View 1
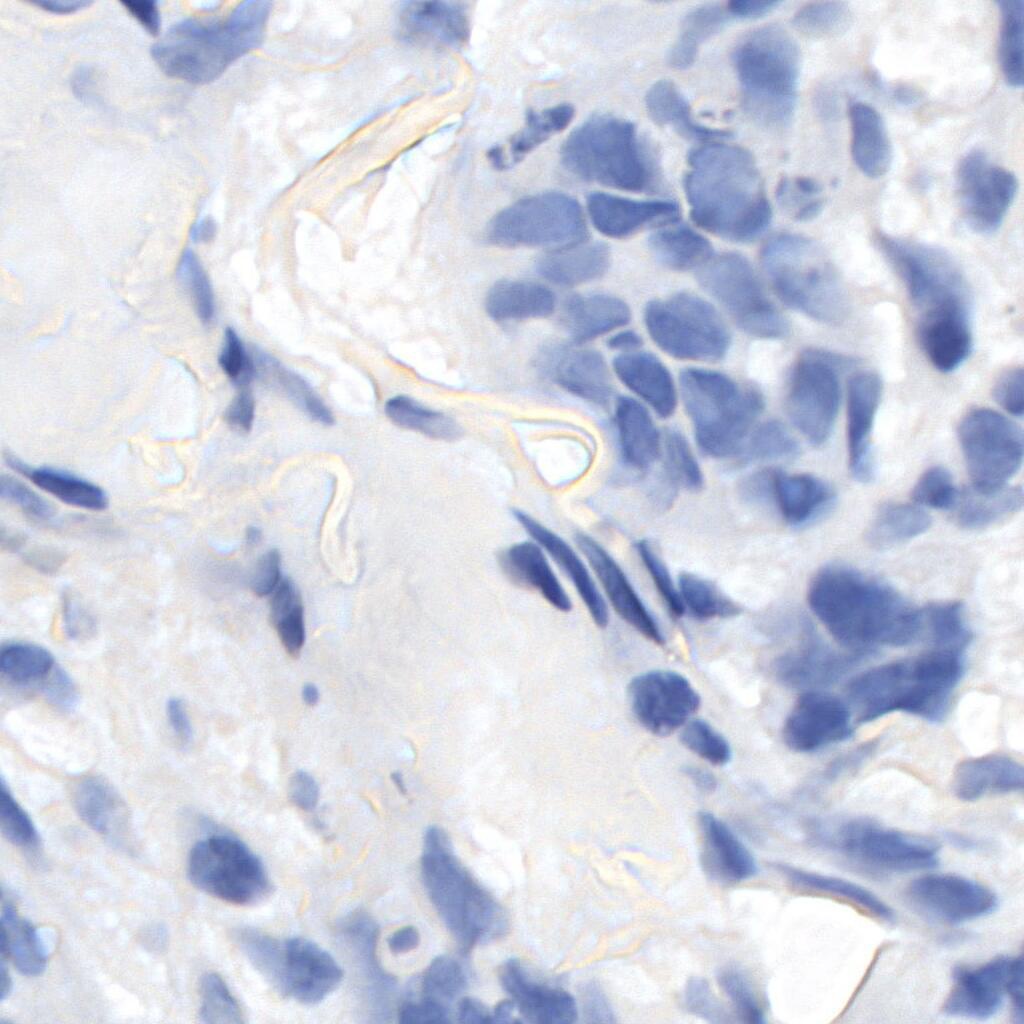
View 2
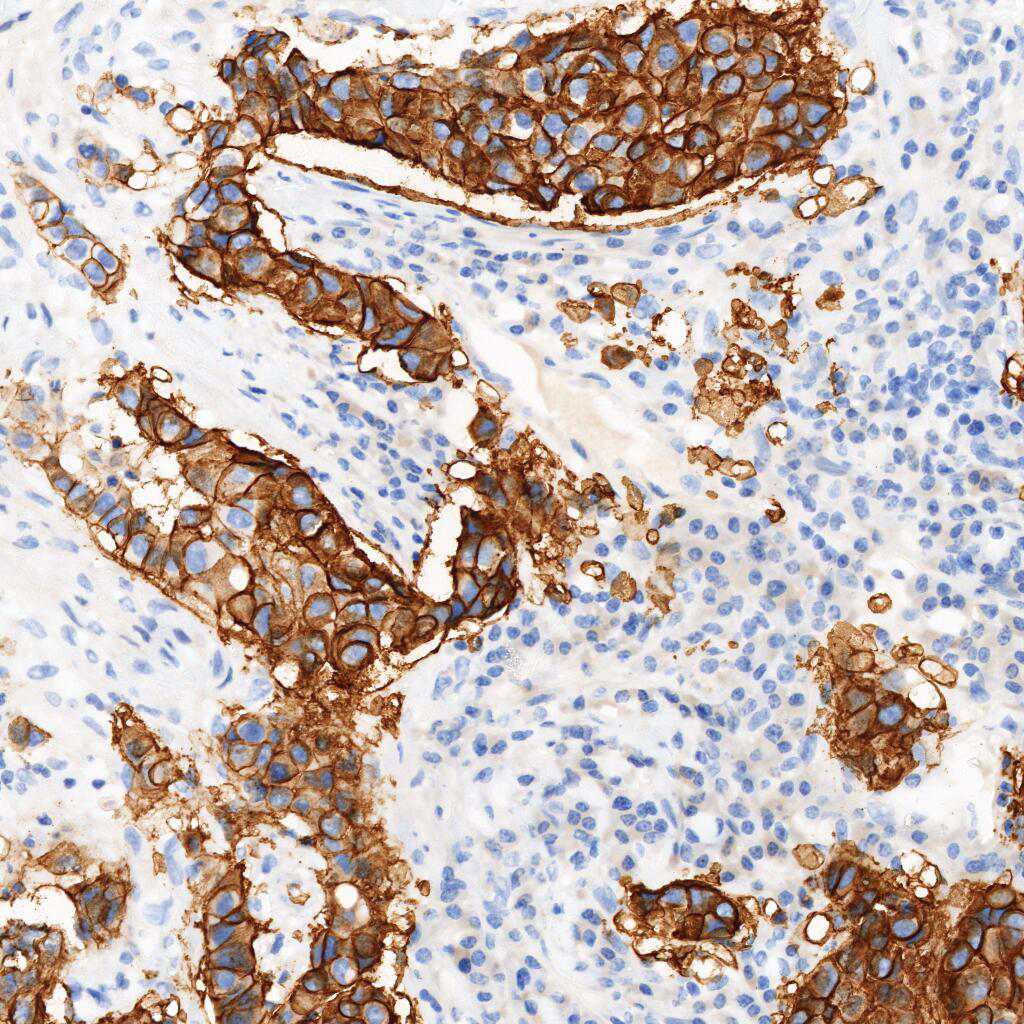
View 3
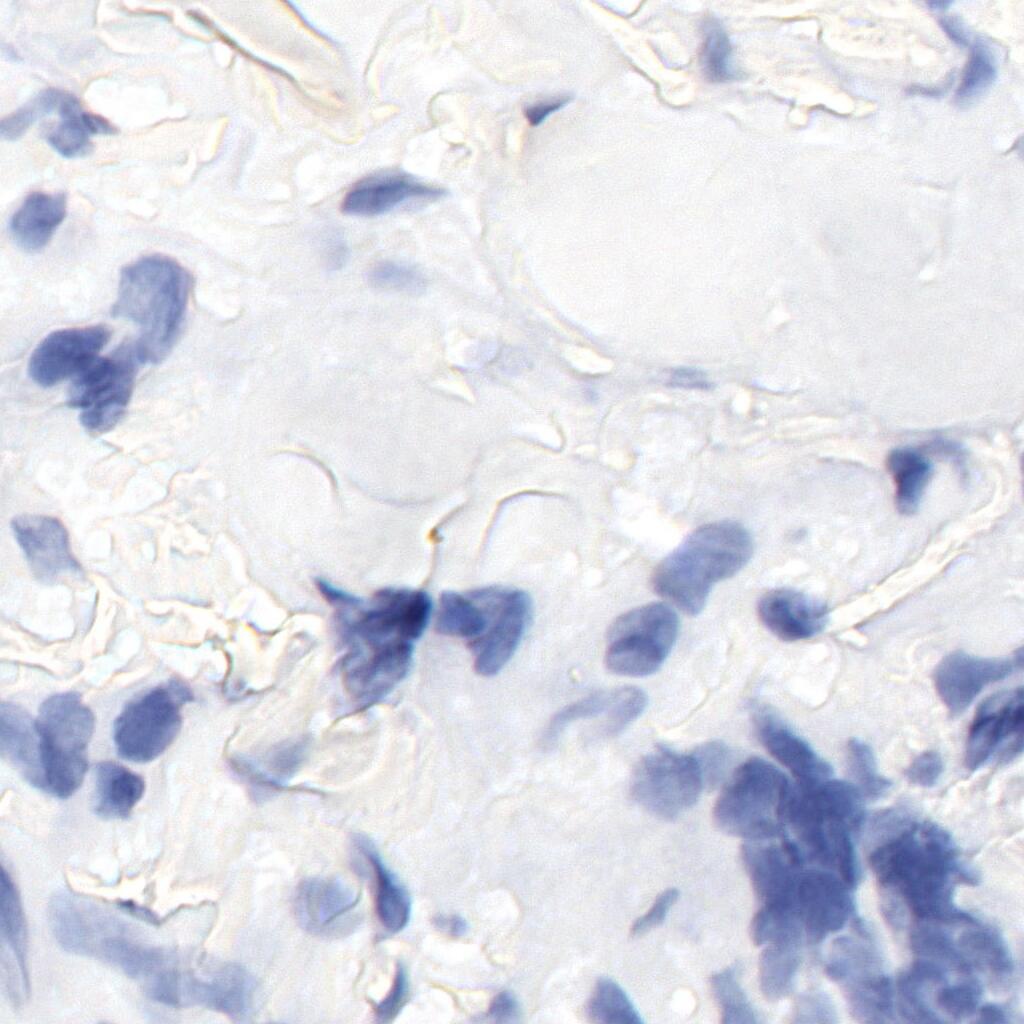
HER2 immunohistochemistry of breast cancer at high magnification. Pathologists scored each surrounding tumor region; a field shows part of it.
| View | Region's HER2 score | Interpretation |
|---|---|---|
| 1 | 0 | negative |
| 2 | 3+ | positive |
| 3 | 0 | negative |